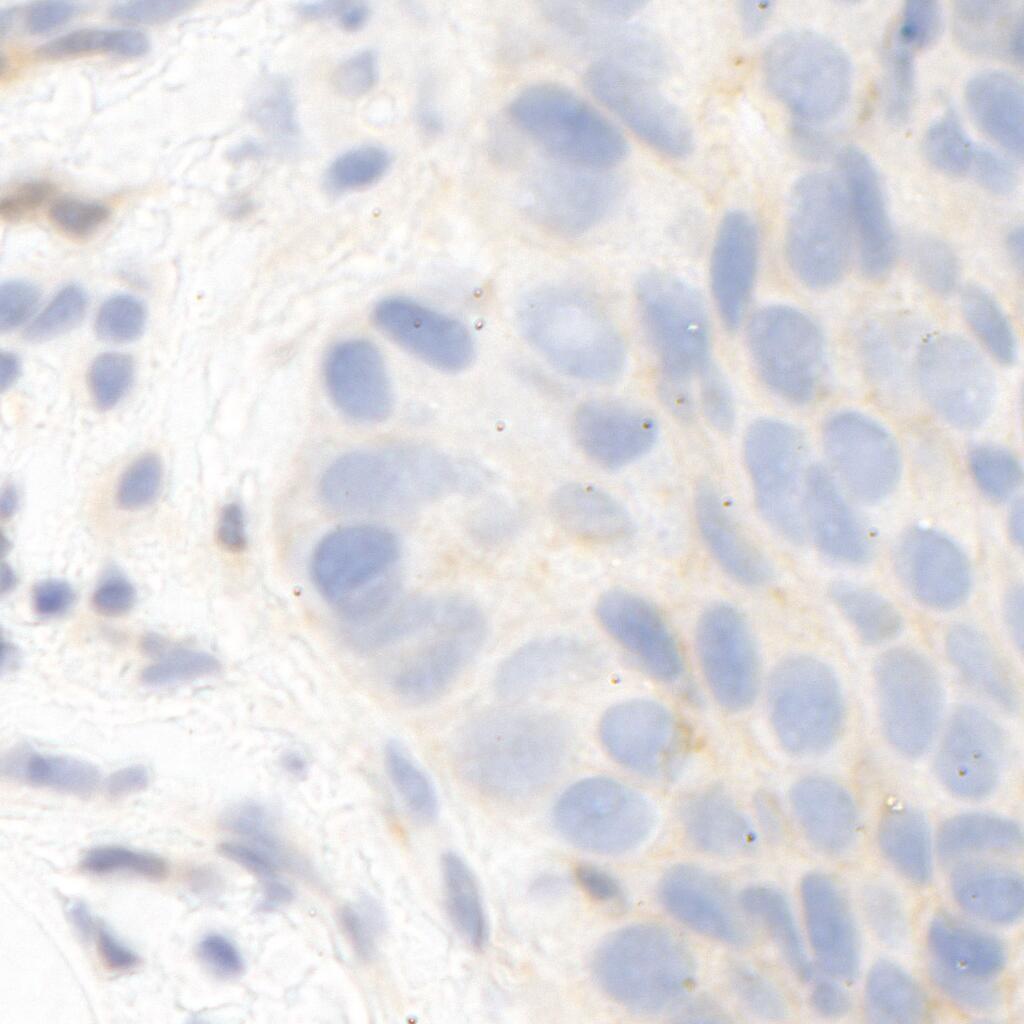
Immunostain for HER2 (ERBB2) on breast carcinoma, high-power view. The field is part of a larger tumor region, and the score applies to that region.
Region's HER2 IHC score: 0, negative.